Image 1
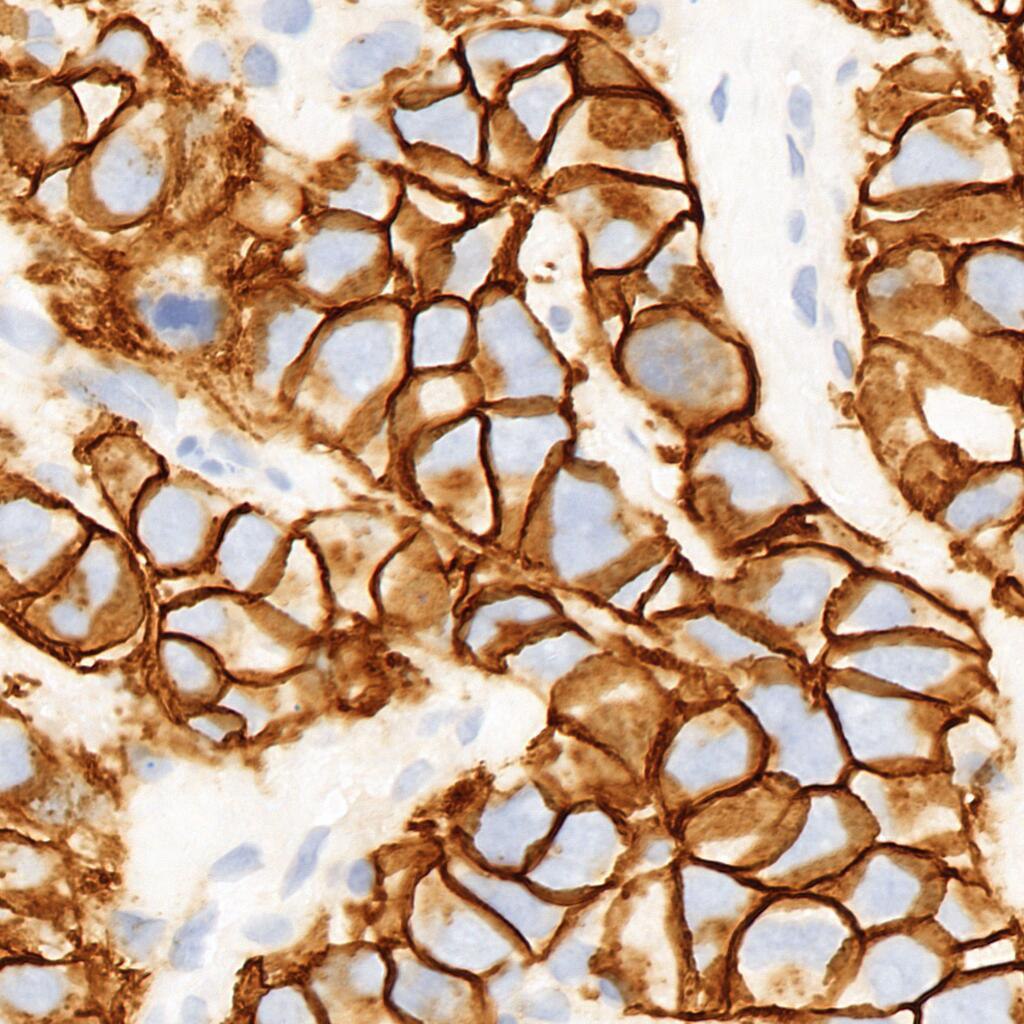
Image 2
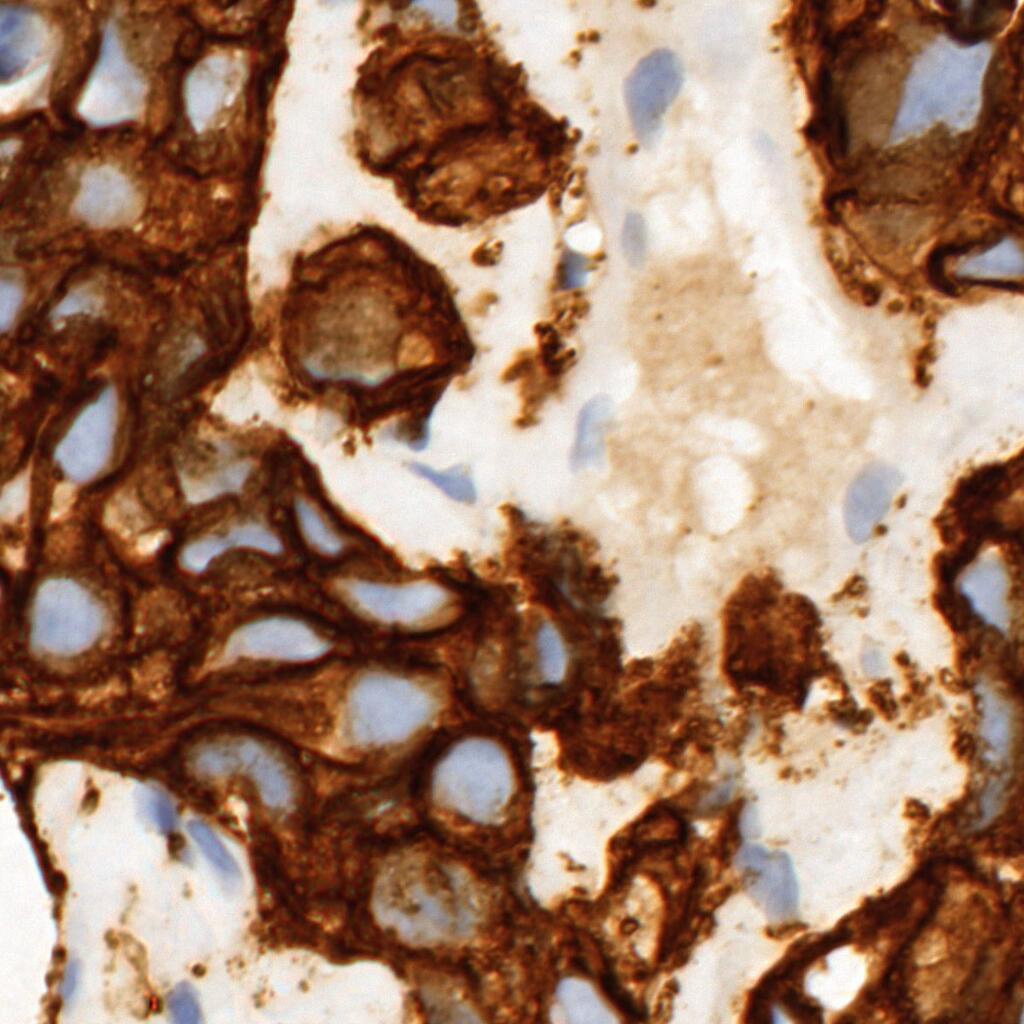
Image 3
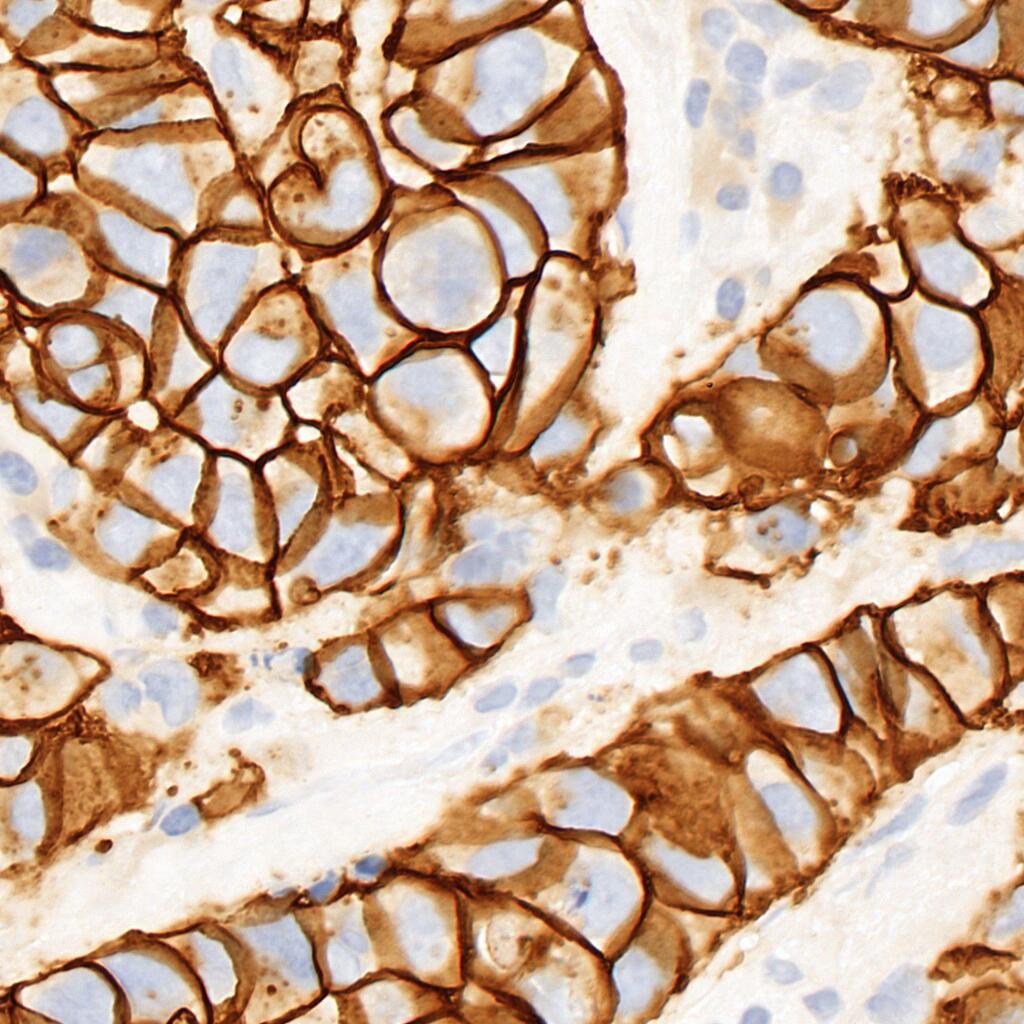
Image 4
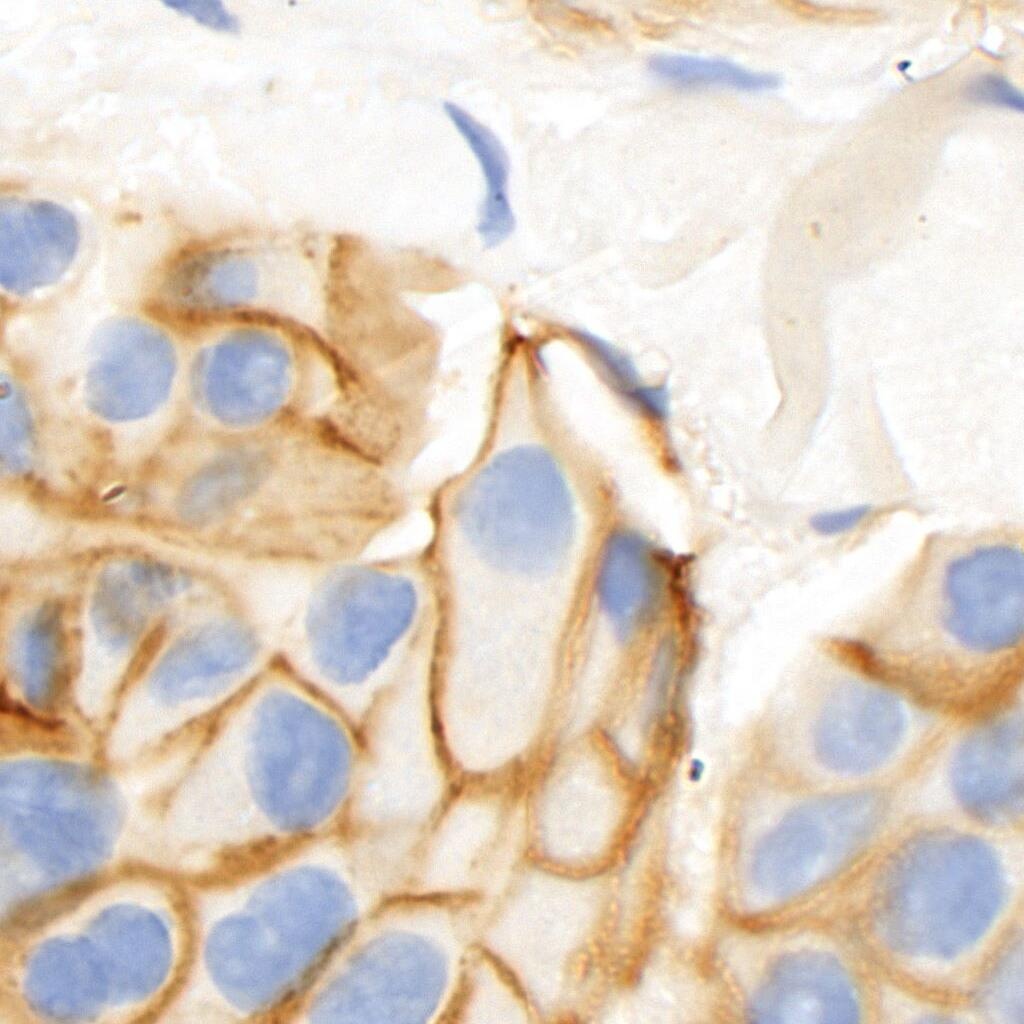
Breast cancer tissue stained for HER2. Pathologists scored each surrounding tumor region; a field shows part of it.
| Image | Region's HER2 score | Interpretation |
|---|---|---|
| 1 | 3+ | positive |
| 2 | 3+ | positive |
| 3 | 3+ | positive |
| 4 | 2+ | equivocal |